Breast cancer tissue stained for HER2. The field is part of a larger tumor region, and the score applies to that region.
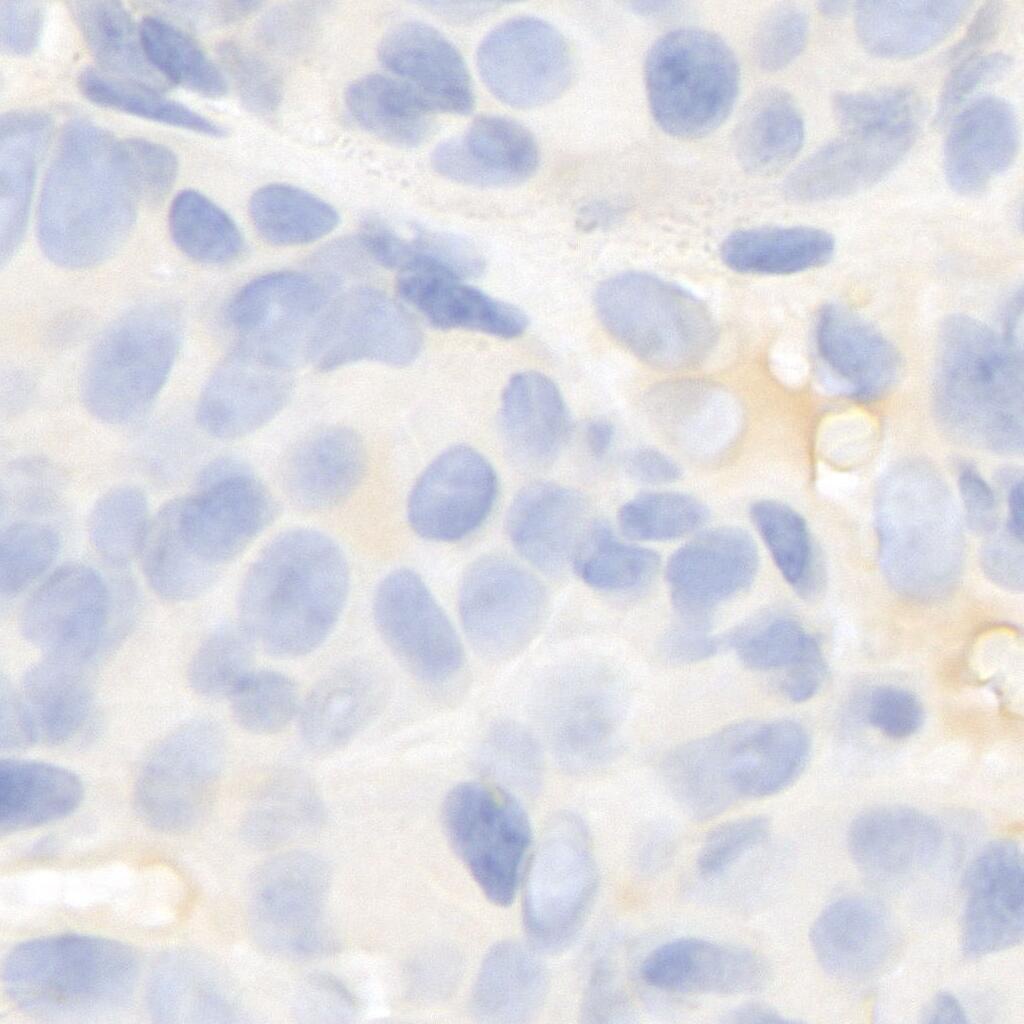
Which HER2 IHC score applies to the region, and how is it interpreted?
Region's HER2 IHC score: 0 (negative).